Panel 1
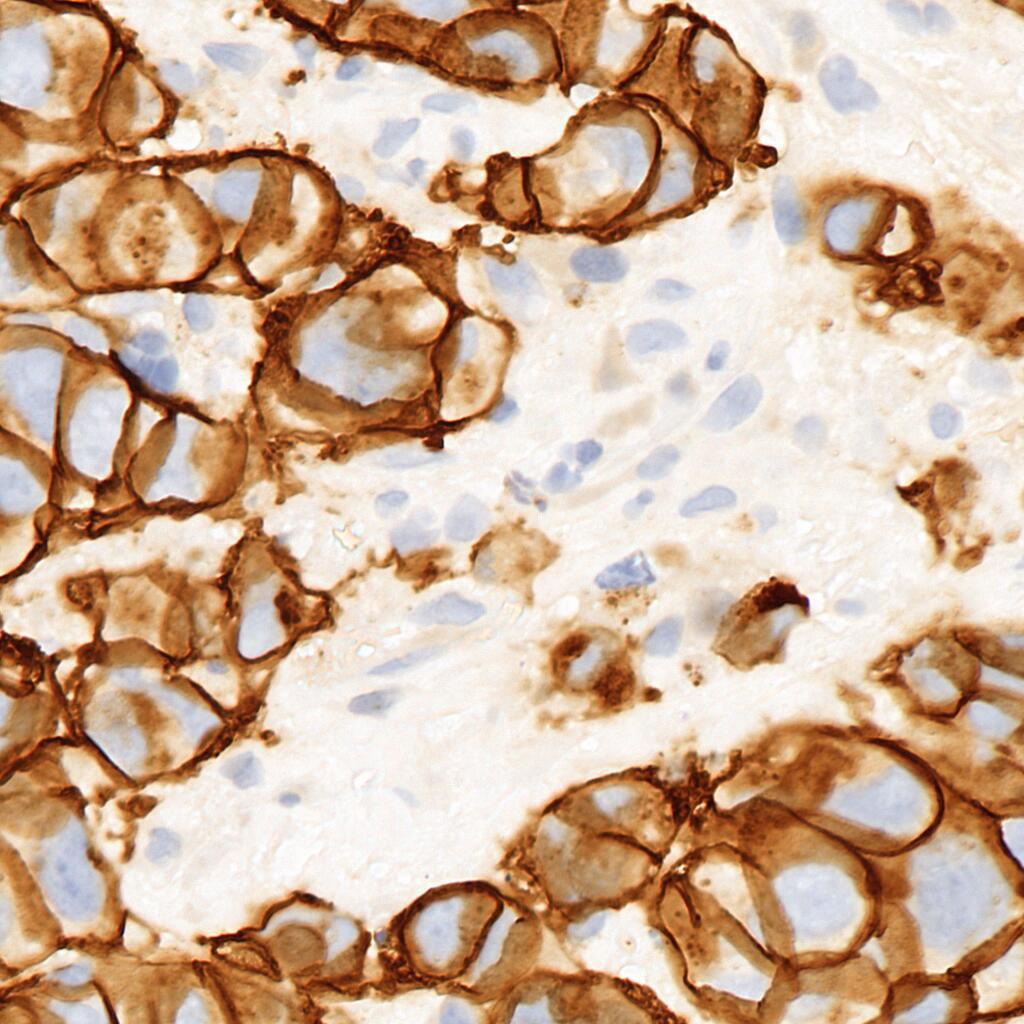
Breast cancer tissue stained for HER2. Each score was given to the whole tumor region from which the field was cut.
{"region_her2_ihc_score": "3+", "interpretation": "positive"}
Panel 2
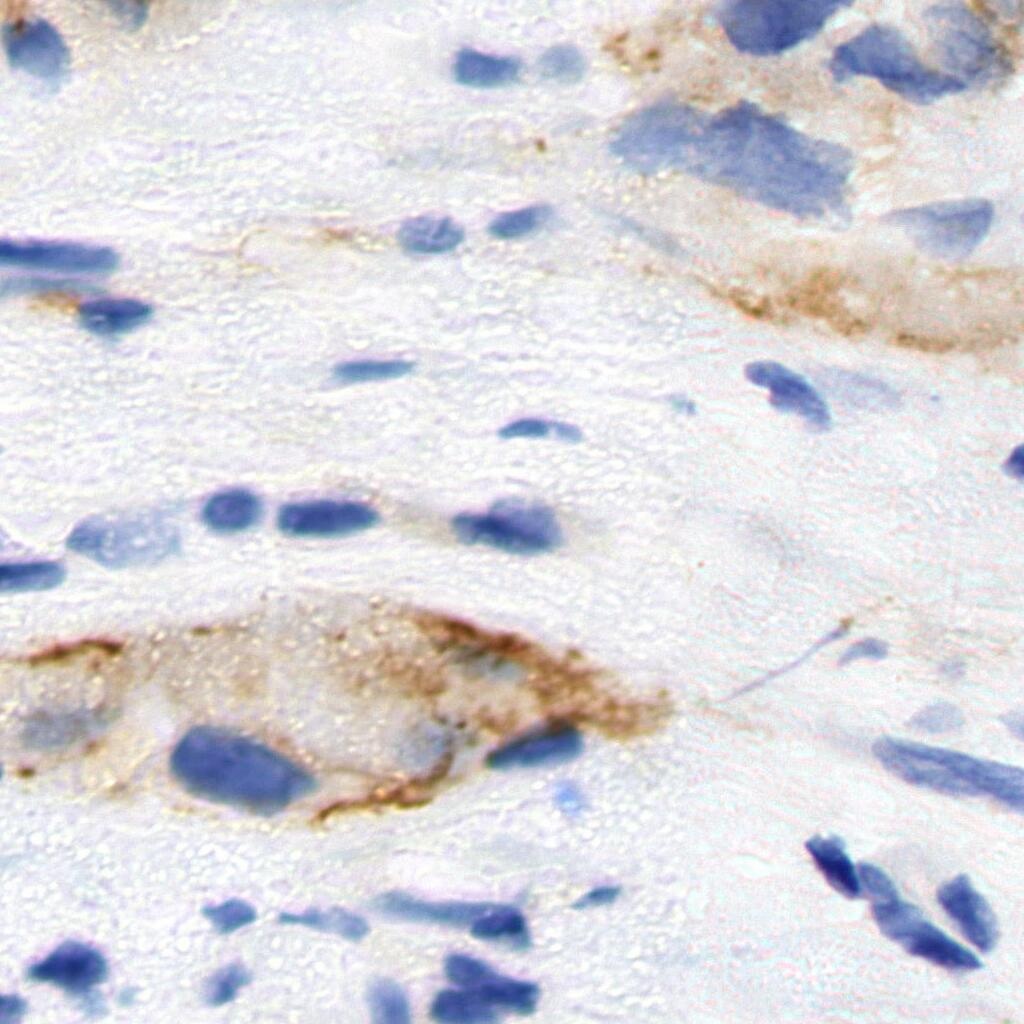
{"region_her2_ihc_score": "2+", "interpretation": "equivocal"}